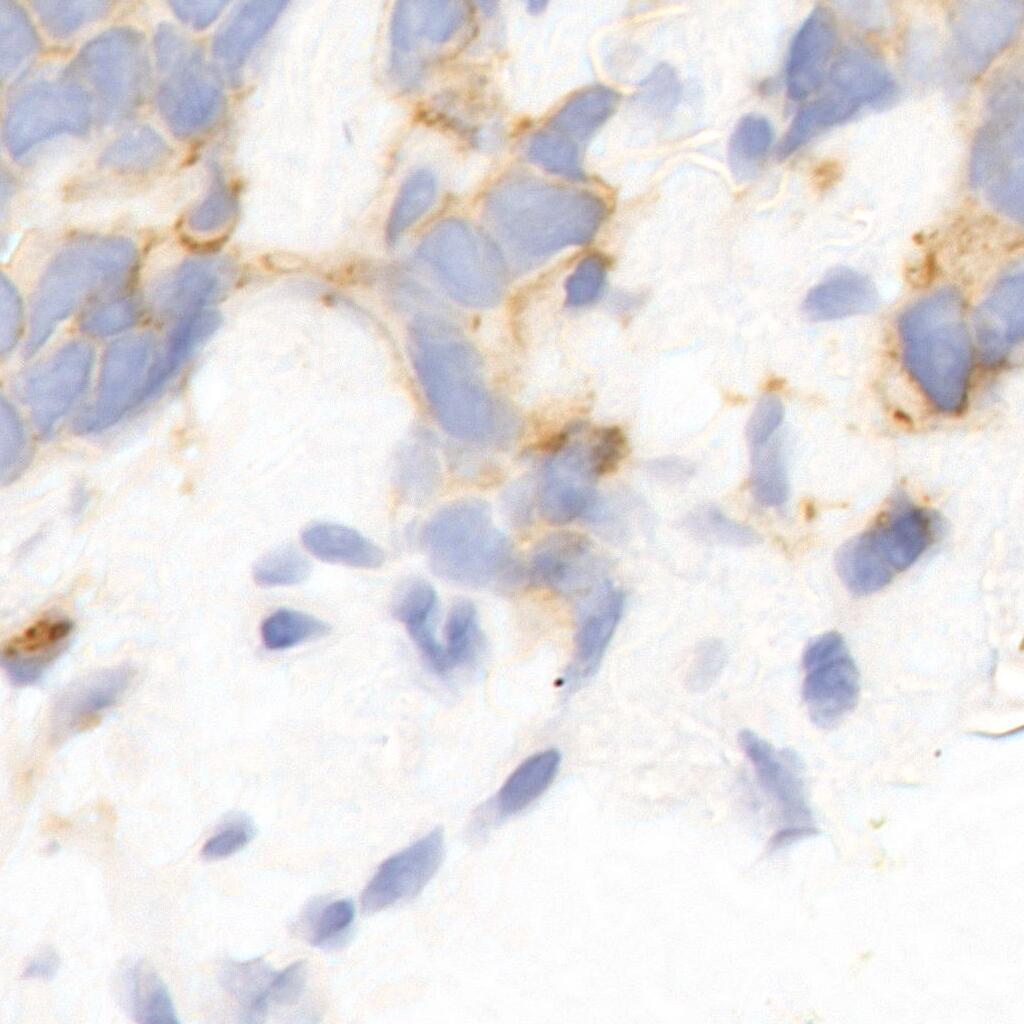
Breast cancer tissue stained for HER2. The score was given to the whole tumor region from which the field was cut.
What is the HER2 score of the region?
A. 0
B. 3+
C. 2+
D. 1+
D. 1+